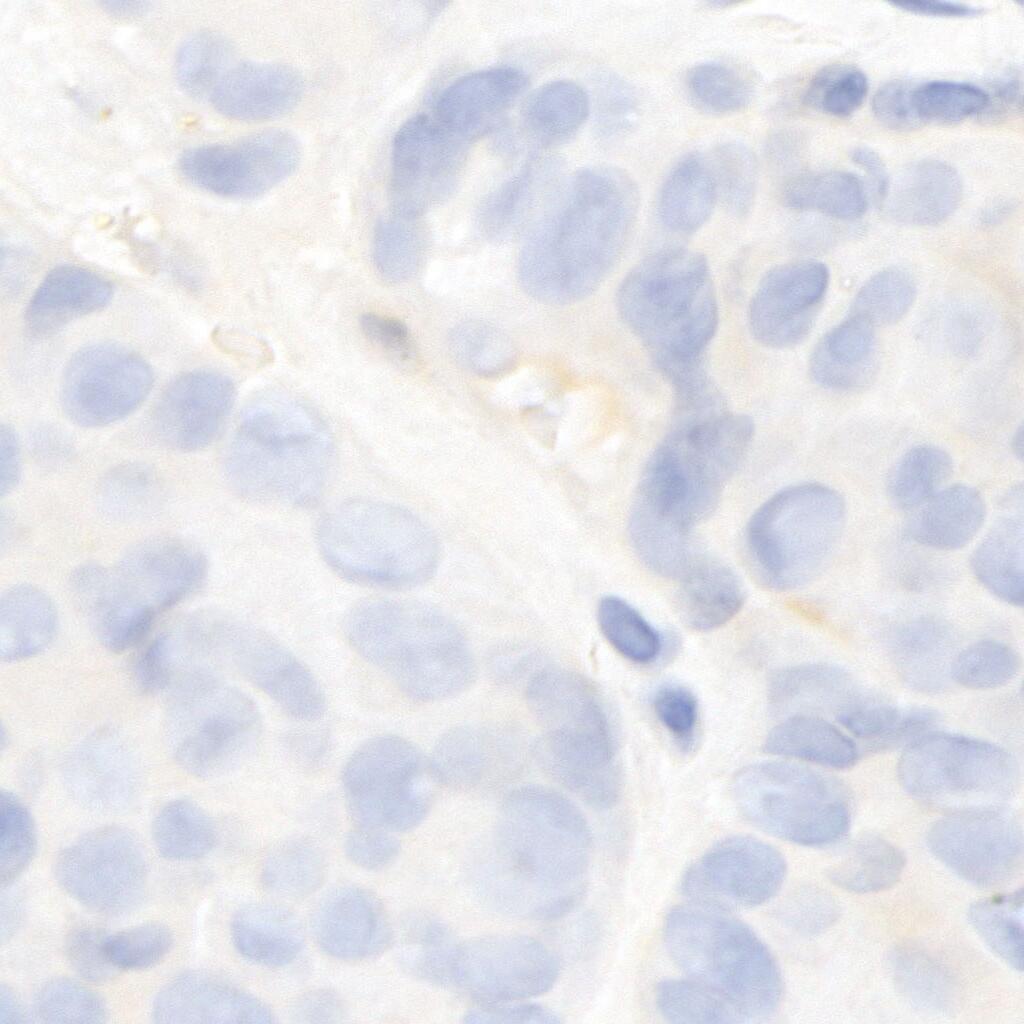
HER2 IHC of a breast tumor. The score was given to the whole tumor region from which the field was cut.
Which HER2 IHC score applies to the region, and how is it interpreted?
The region scores 0, which is negative.